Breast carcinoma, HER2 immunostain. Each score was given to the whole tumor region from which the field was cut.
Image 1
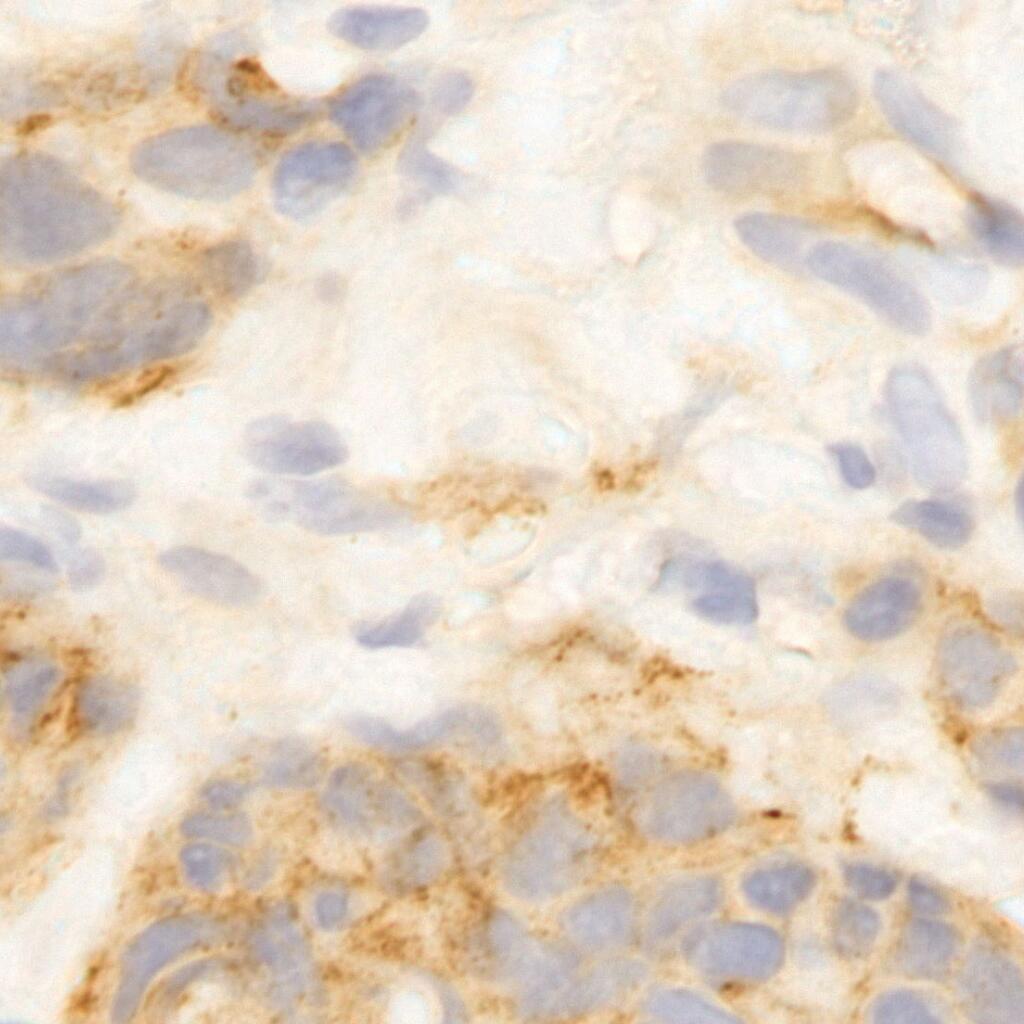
The region scores 1+, a score defined as faint or weak, incomplete membrane staining. The result is negative.
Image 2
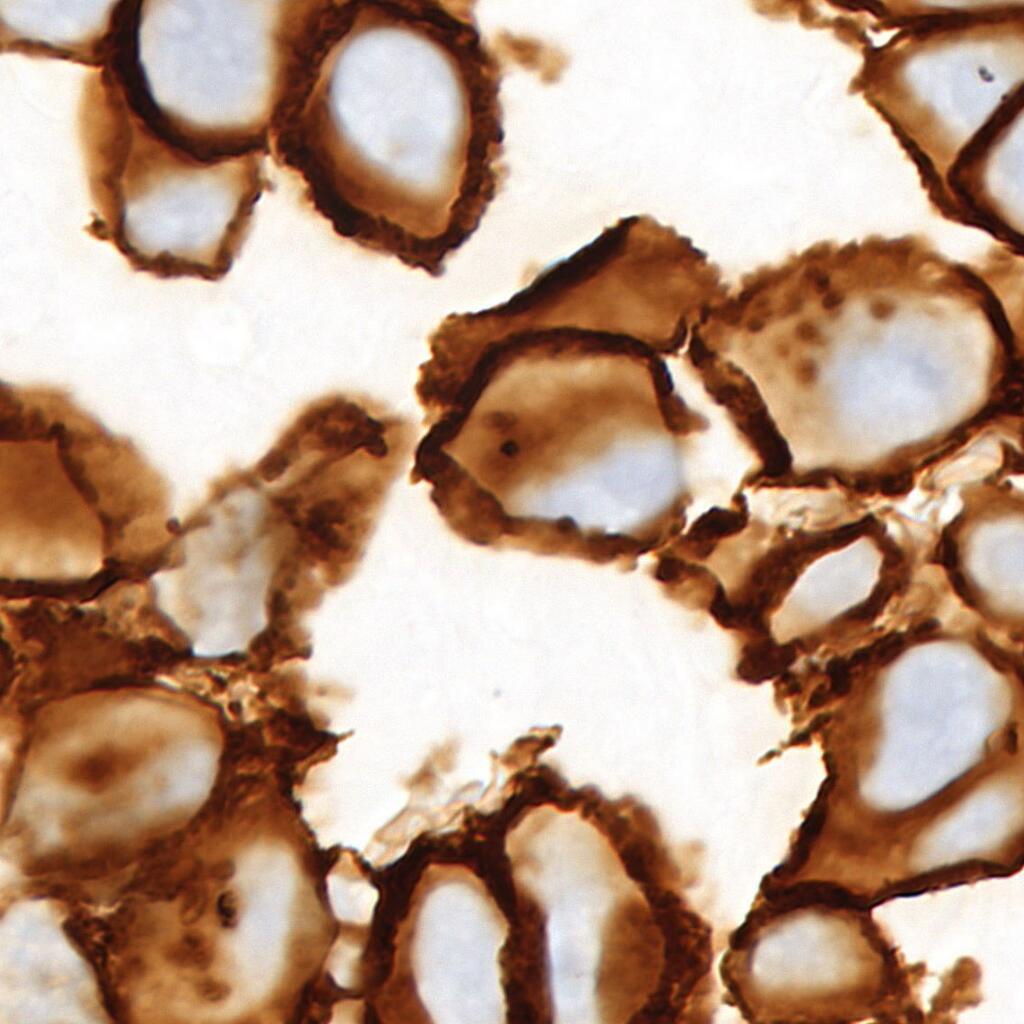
The region scores 3+, which is positive.